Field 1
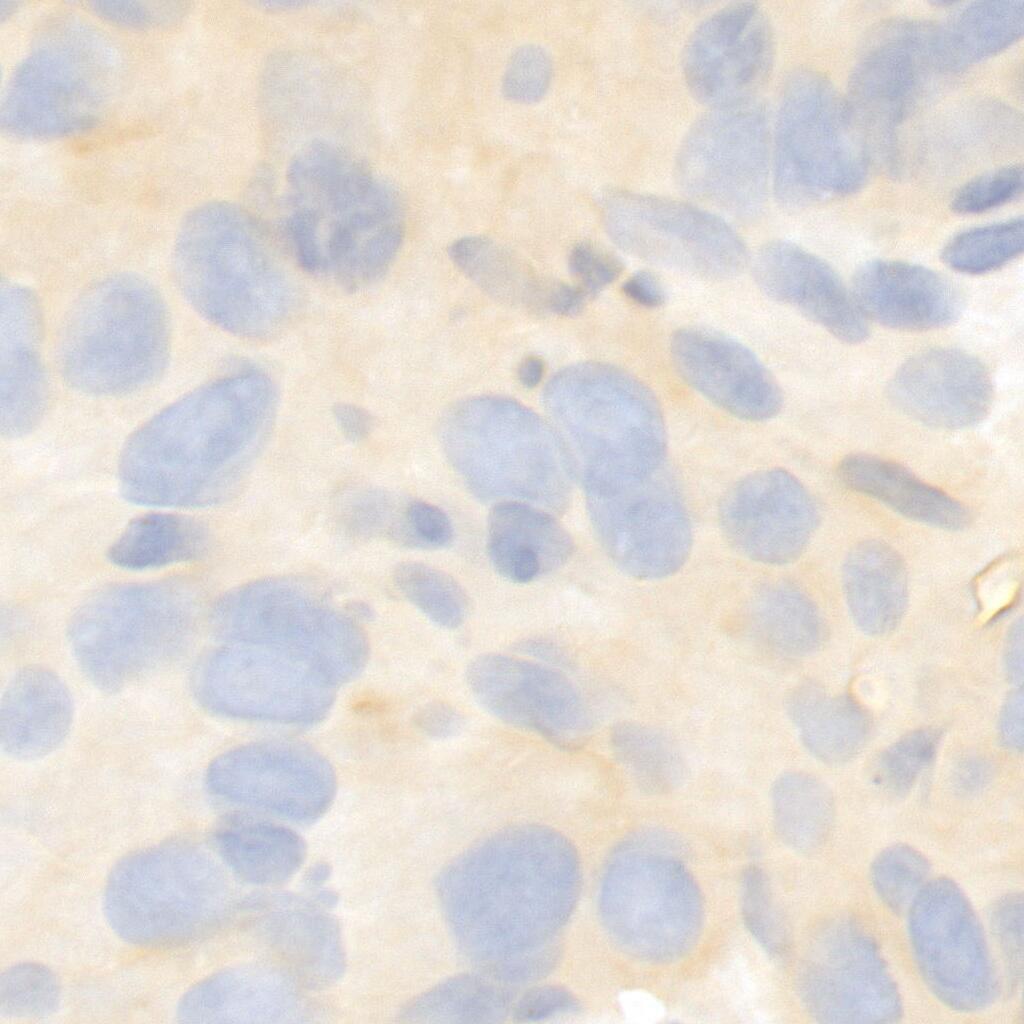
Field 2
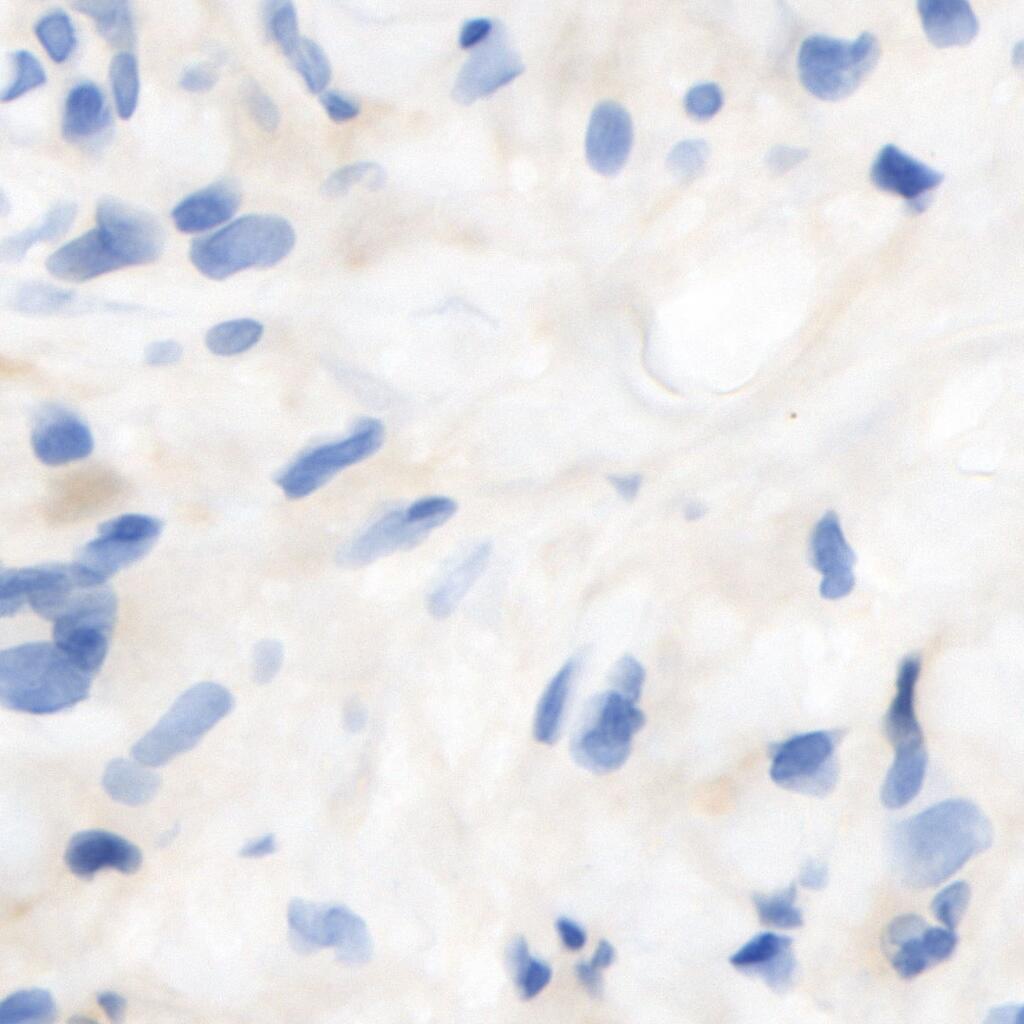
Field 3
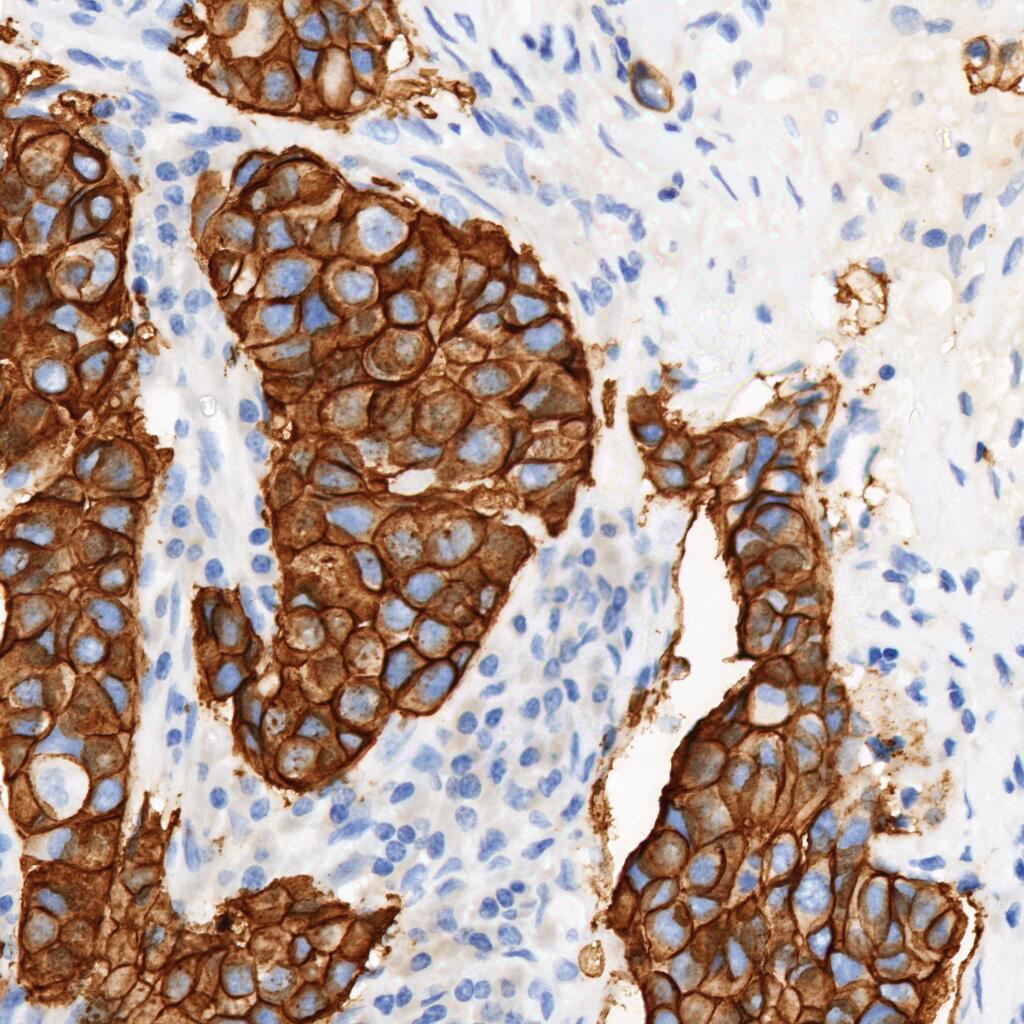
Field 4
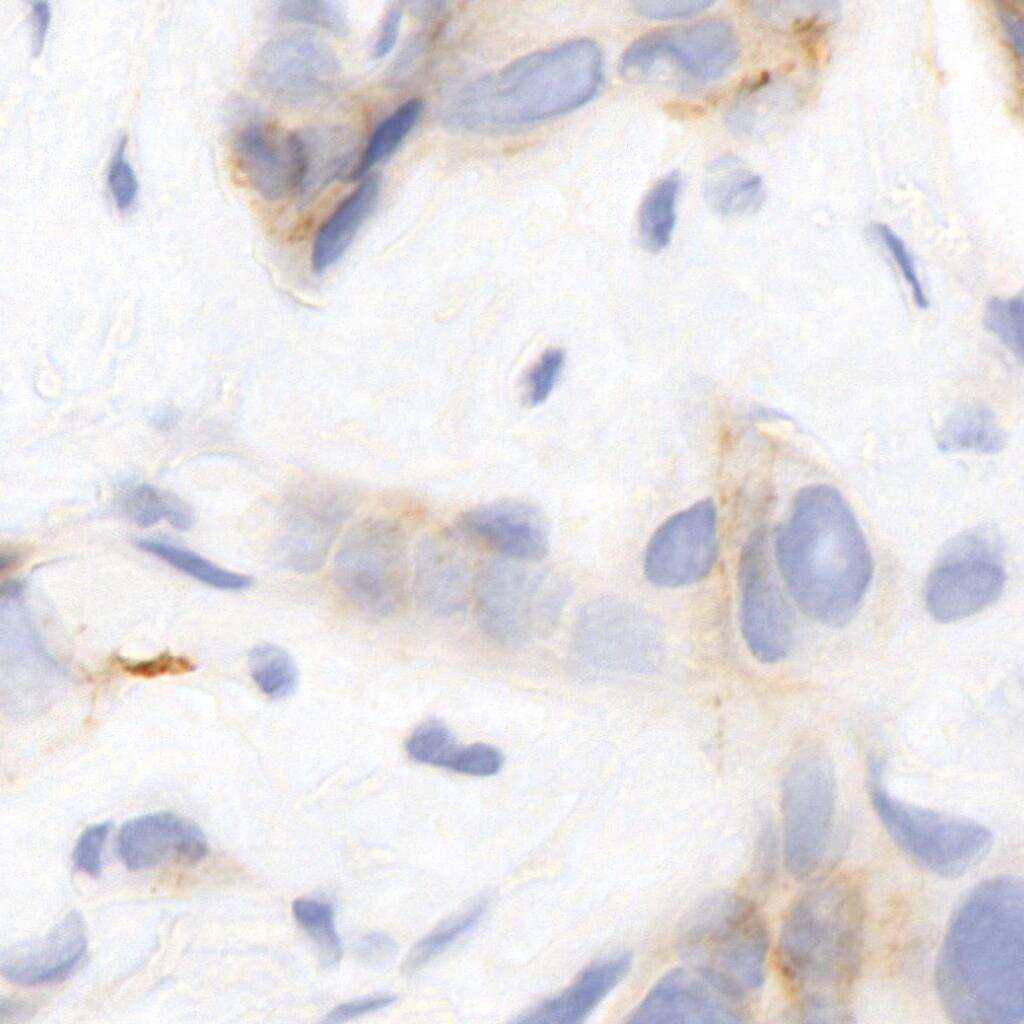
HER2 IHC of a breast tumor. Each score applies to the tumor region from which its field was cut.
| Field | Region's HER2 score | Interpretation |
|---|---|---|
| 1 | 1+ | negative |
| 2 | 0 | negative |
| 3 | 3+ | positive |
| 4 | 1+ | negative |